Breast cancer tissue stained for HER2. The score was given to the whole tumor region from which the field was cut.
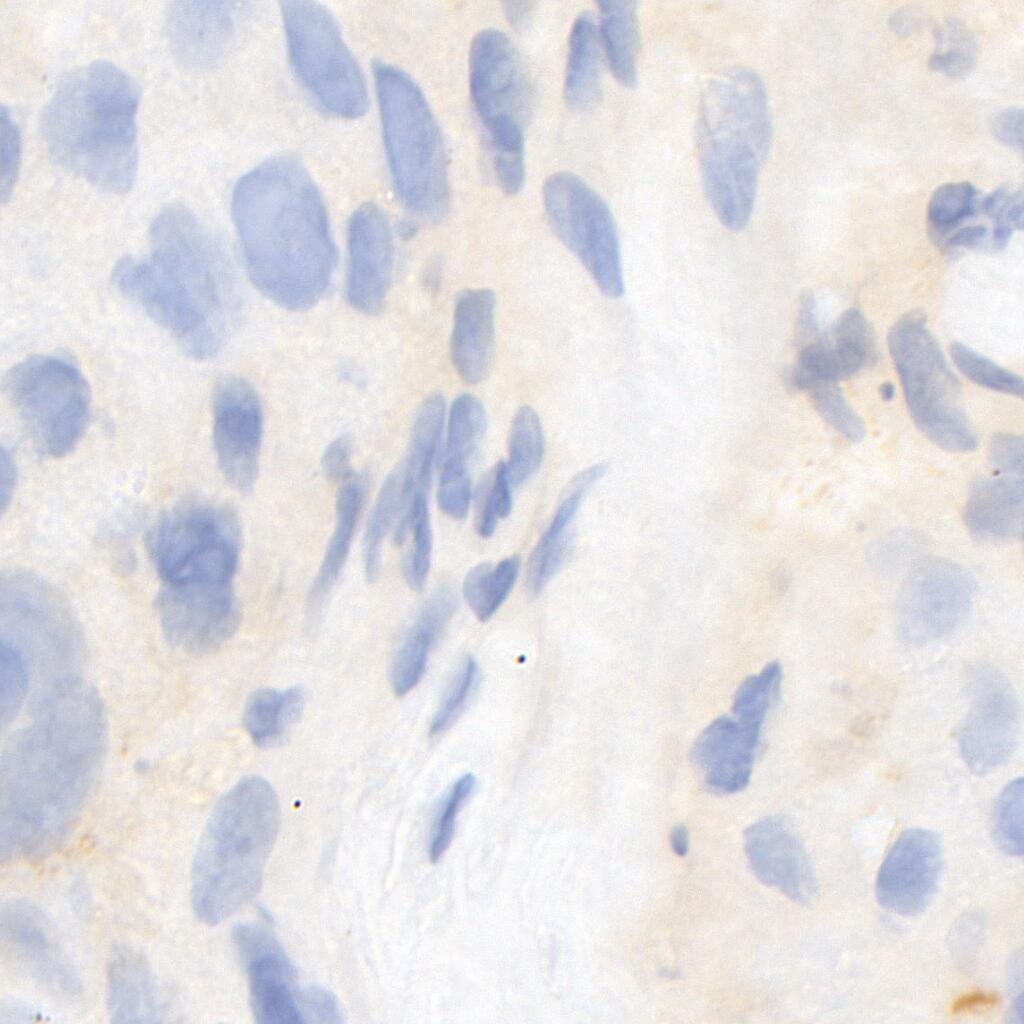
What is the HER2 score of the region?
The region is negative for HER2 by immunohistochemistry (score 0). One field does not decide a patient's score, which is read over all tumor cells in the specimen.